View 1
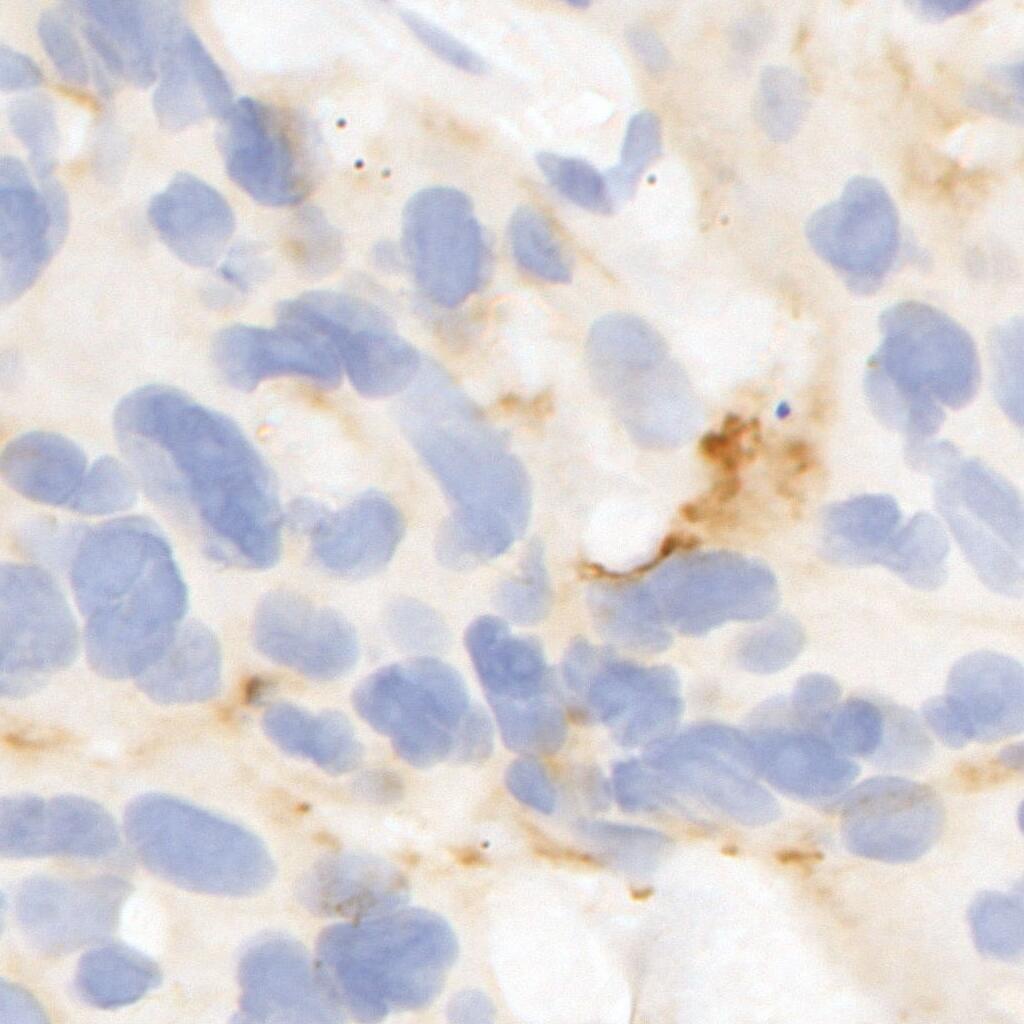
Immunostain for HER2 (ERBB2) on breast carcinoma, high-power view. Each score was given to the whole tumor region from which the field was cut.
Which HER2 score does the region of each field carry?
IHC score of the tumor region: 1+ (negative). A patient's HER2 score is read over the whole tumor, not one field.
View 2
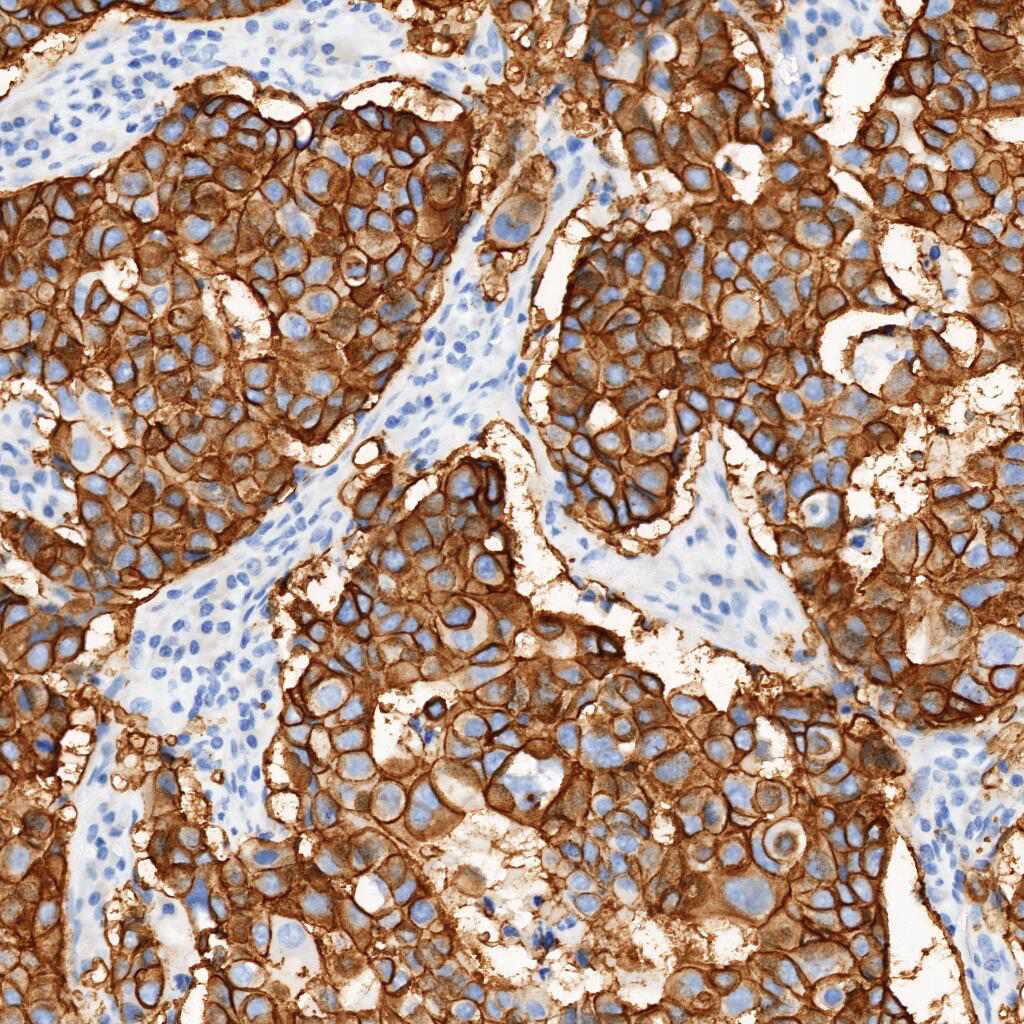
Region's HER2 IHC score: 3+, positive. This score means strong, complete circumferential membrane staining in more than 10% of tumor cells.